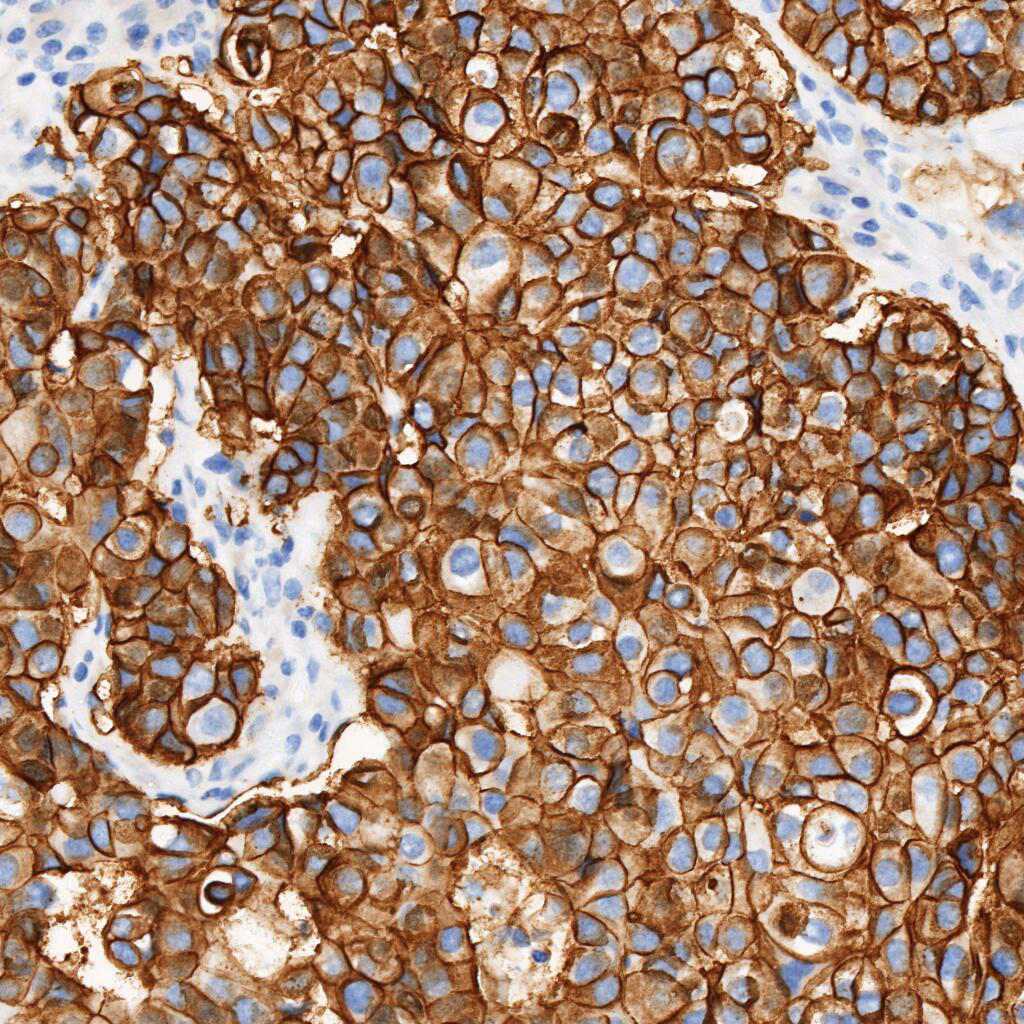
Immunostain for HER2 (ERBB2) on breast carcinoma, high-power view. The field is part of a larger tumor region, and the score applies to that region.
Region's HER2 IHC score: 3+ (positive).